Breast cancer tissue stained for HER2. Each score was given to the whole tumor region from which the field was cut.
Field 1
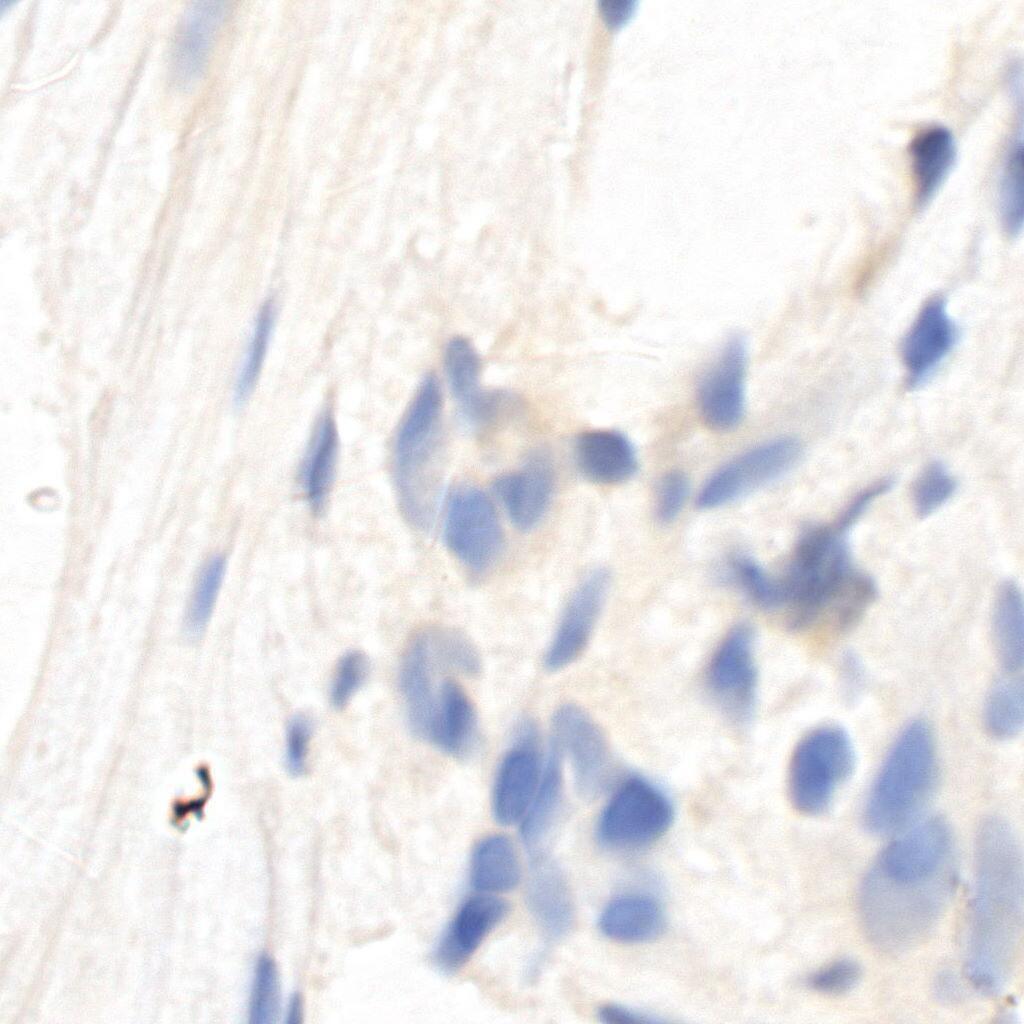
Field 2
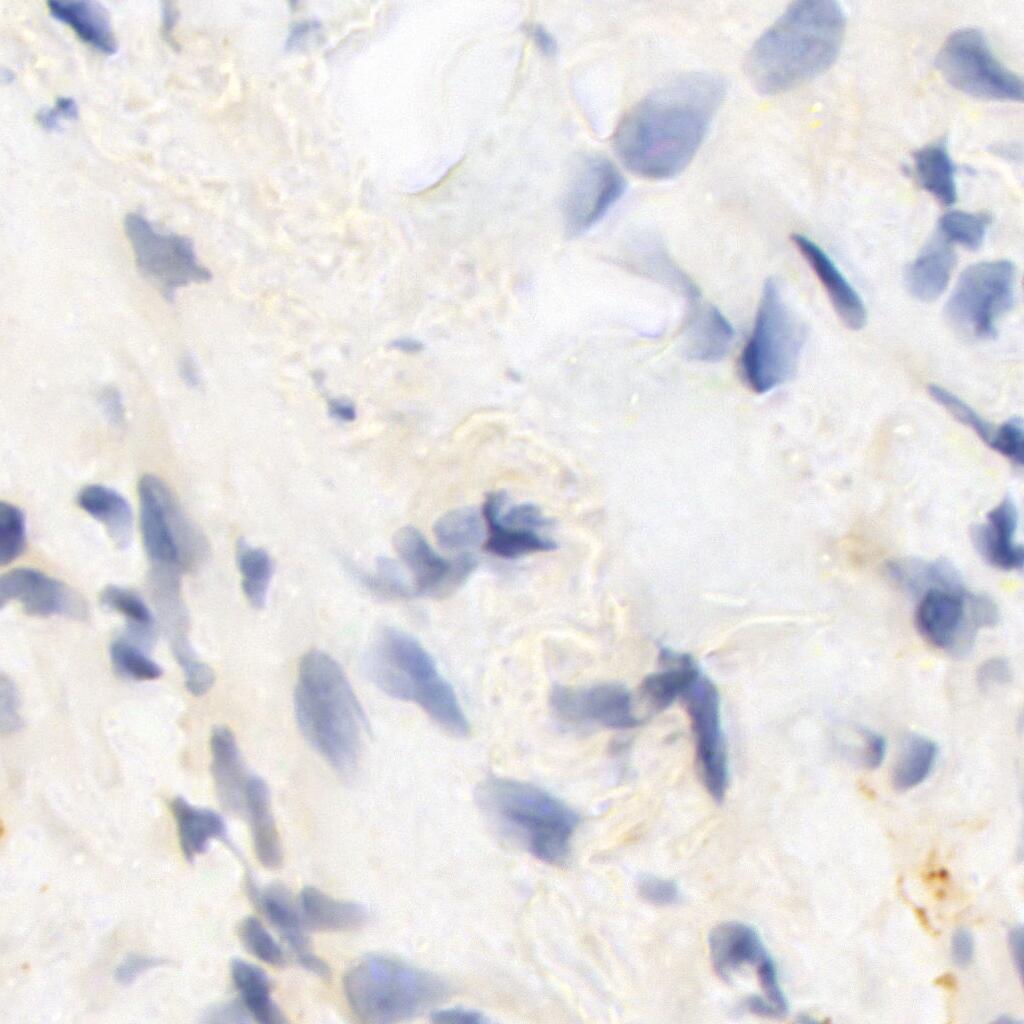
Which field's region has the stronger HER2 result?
The region of Field 2 (1+) scores higher than the region of Field 1 (0).
Field 1: negative.
Field 2: negative.